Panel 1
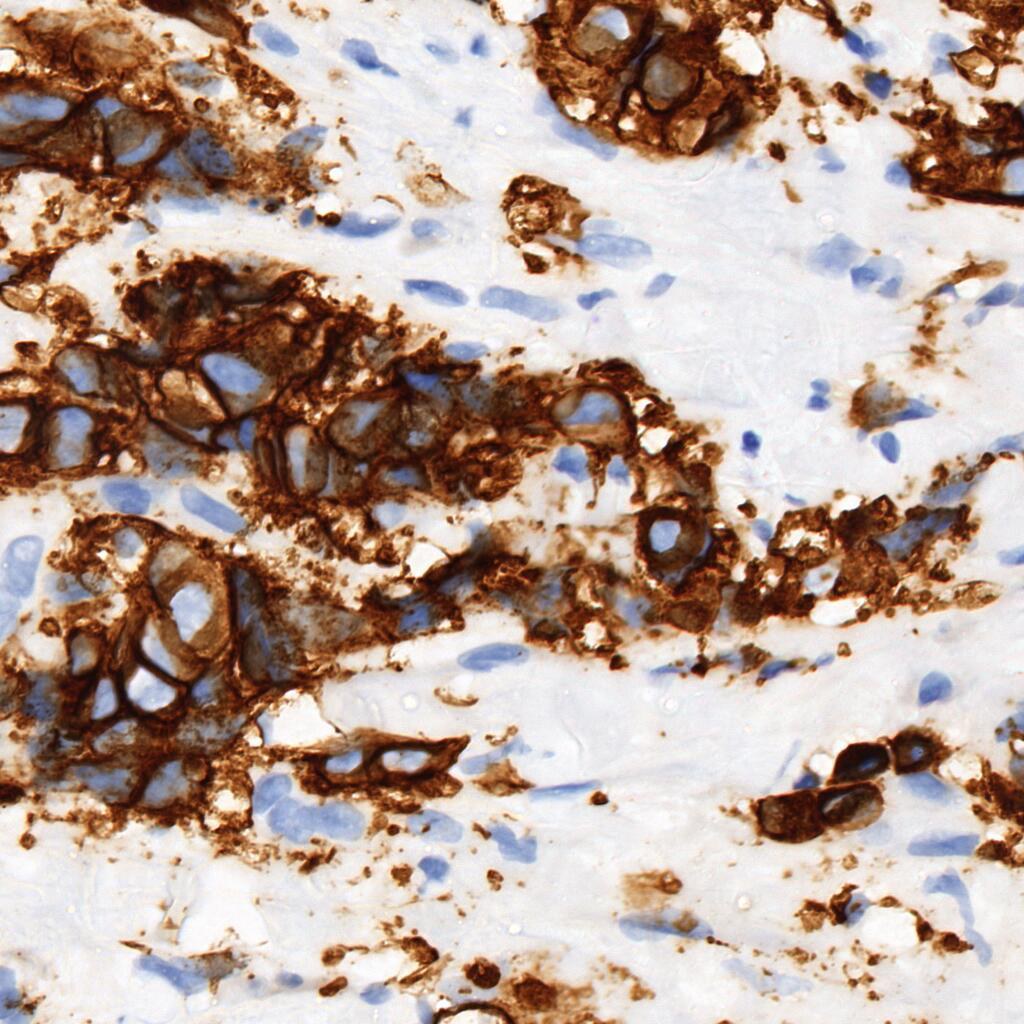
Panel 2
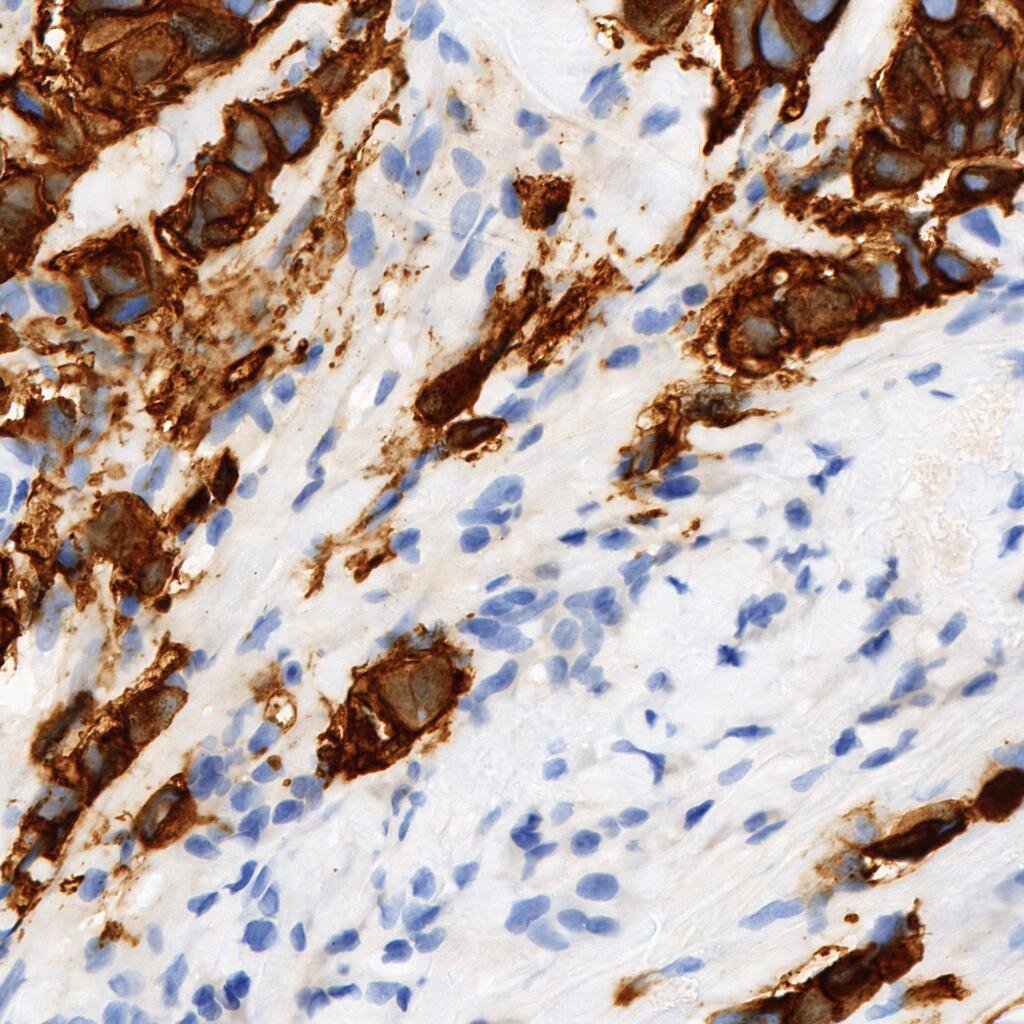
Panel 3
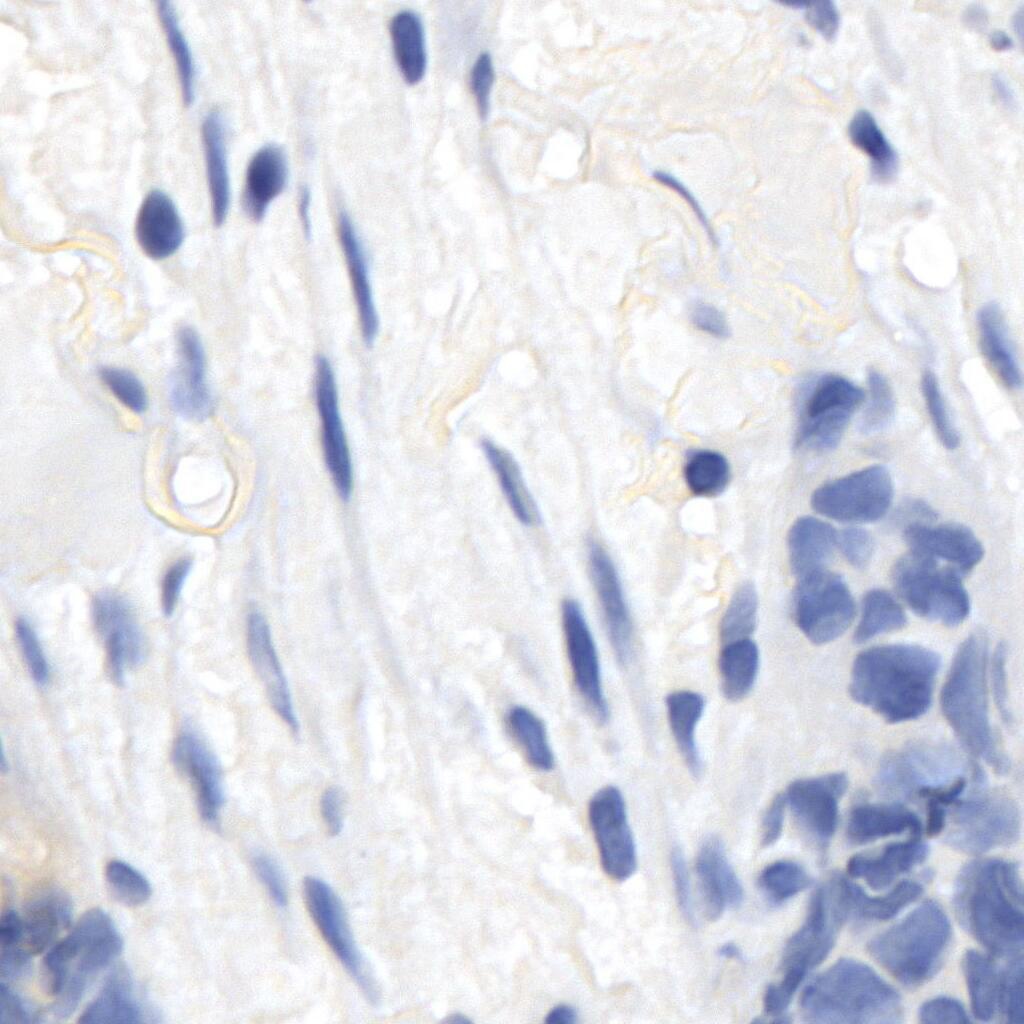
Breast carcinoma, HER2 immunostain.
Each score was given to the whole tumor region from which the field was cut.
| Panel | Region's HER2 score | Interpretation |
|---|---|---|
| 1 | 3+ | positive |
| 2 | 3+ | positive |
| 3 | 0 | negative |